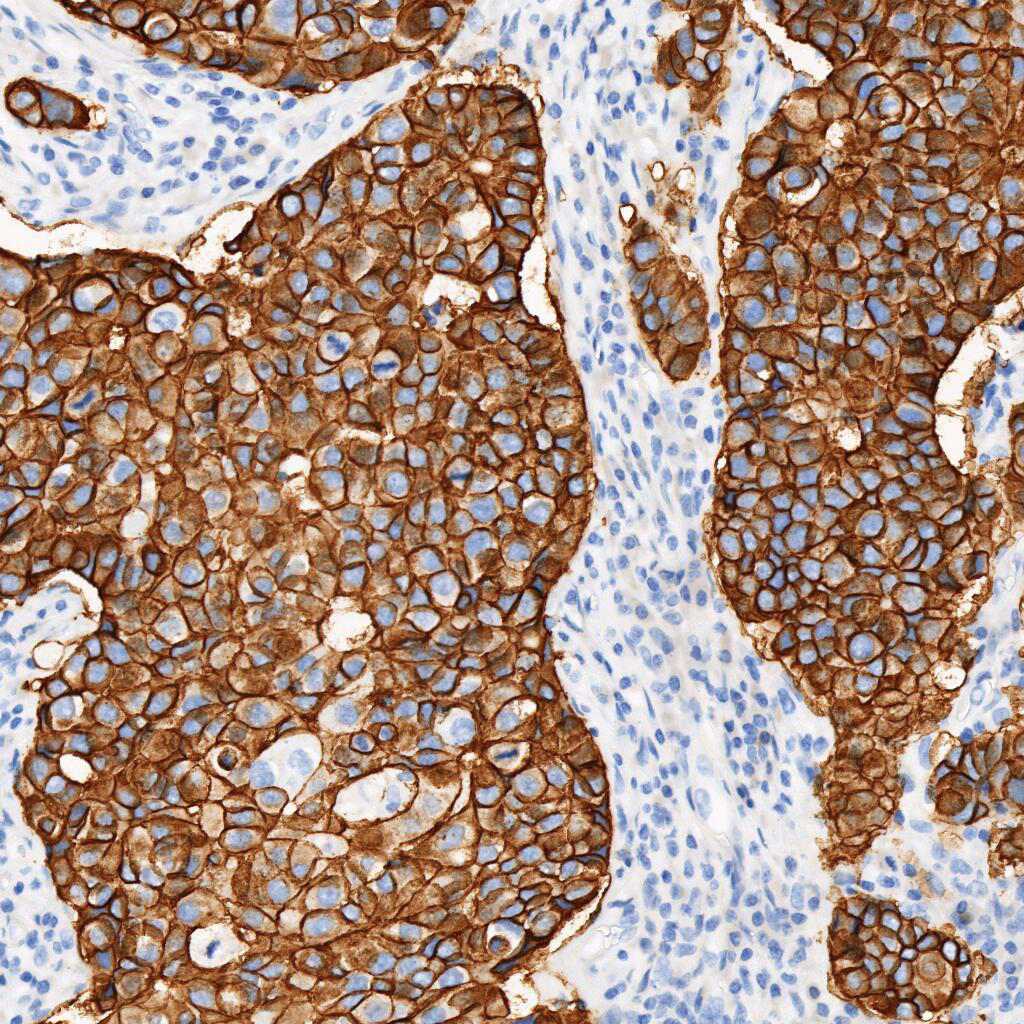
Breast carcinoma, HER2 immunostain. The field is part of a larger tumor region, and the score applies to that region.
HER2 score of the region: 3+, positive. This score means strong, complete circumferential membrane staining in more than 10% of tumor cells.